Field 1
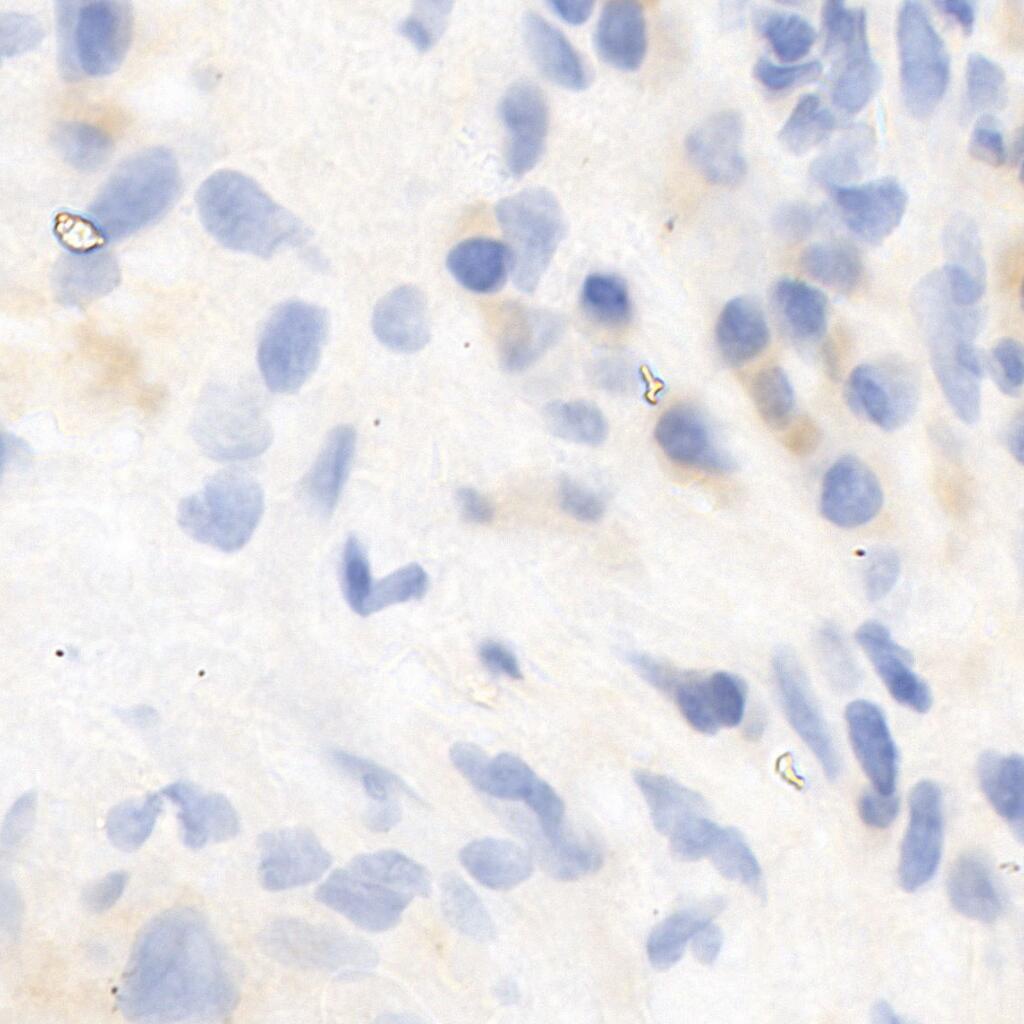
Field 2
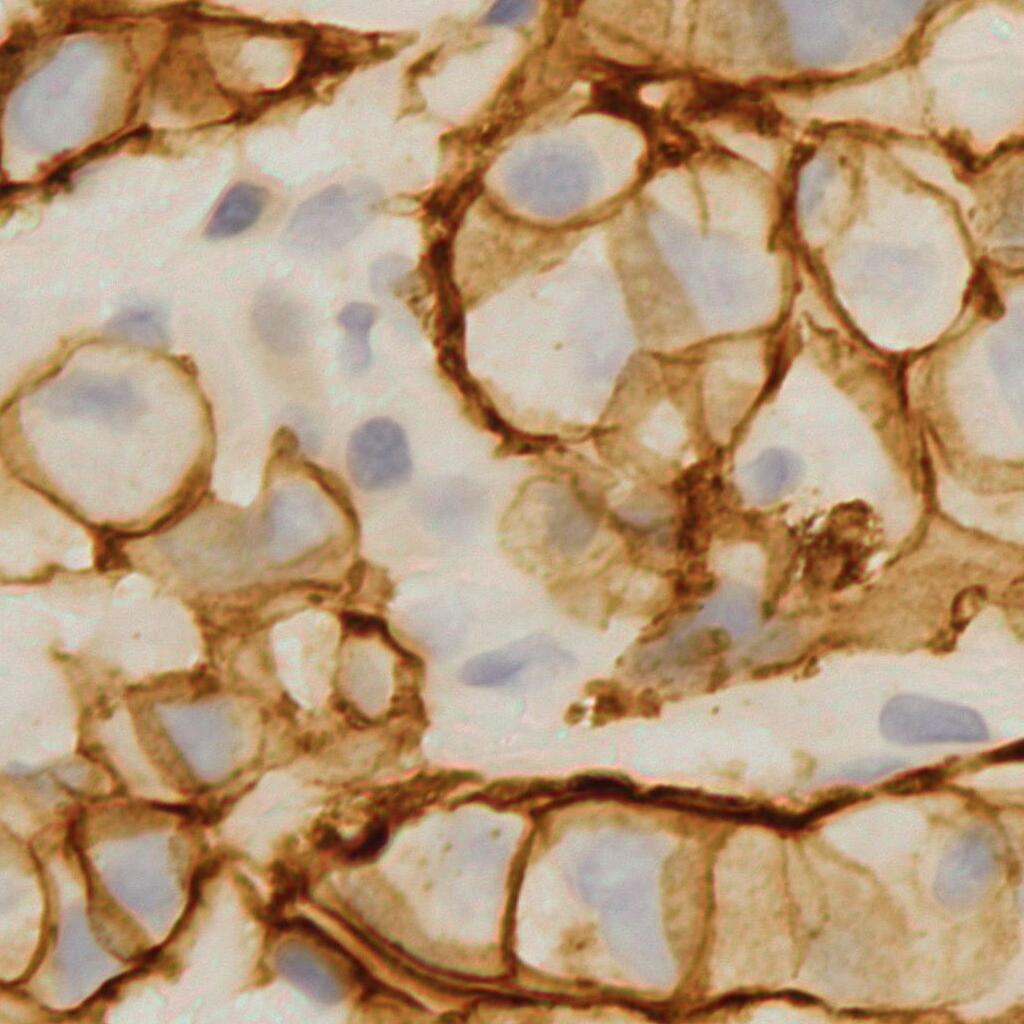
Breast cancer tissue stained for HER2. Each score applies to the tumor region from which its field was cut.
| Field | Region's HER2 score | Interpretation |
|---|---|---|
| 1 | 0 | negative |
| 2 | 3+ | positive |